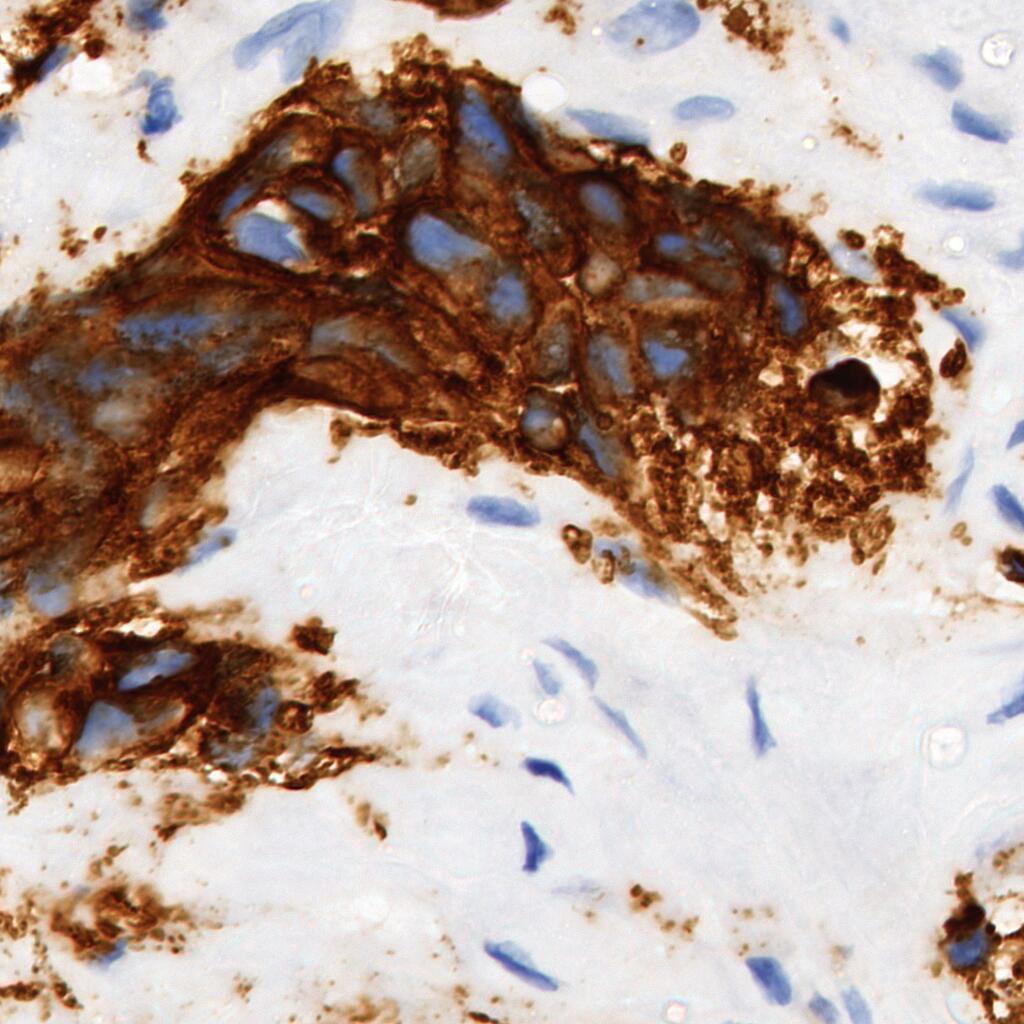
HER2 IHC of a breast tumor.
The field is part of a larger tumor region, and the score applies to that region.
IHC score of the tumor region: 3+, positive. This score means intense, complete circumferential membrane staining in over 10% of tumor cells.